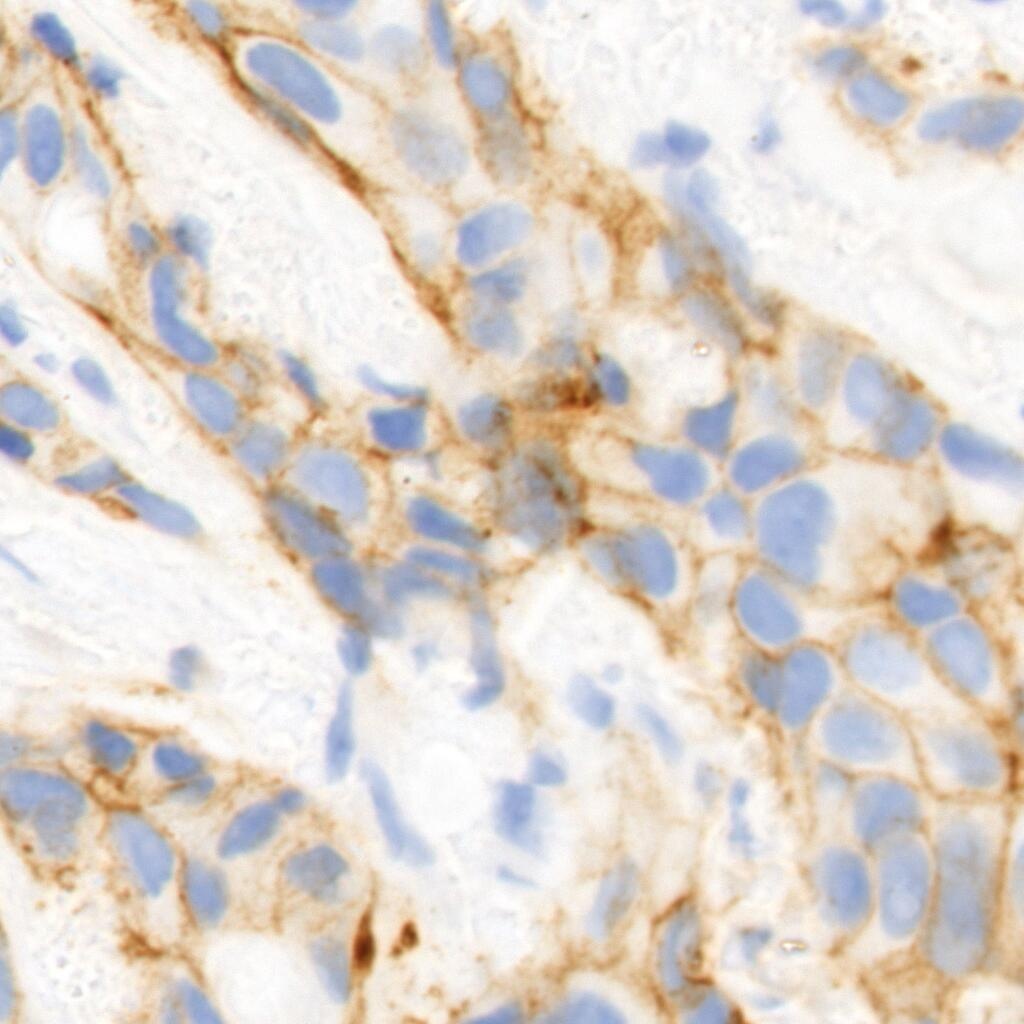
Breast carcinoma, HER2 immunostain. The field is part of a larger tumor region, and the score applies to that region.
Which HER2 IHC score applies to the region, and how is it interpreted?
The region scores 2+, a score defined as weak to moderate complete membrane staining in more than 10% of tumor cells. The result is equivocal. One field does not decide a patient's score, which is read over all tumor cells in the specimen.